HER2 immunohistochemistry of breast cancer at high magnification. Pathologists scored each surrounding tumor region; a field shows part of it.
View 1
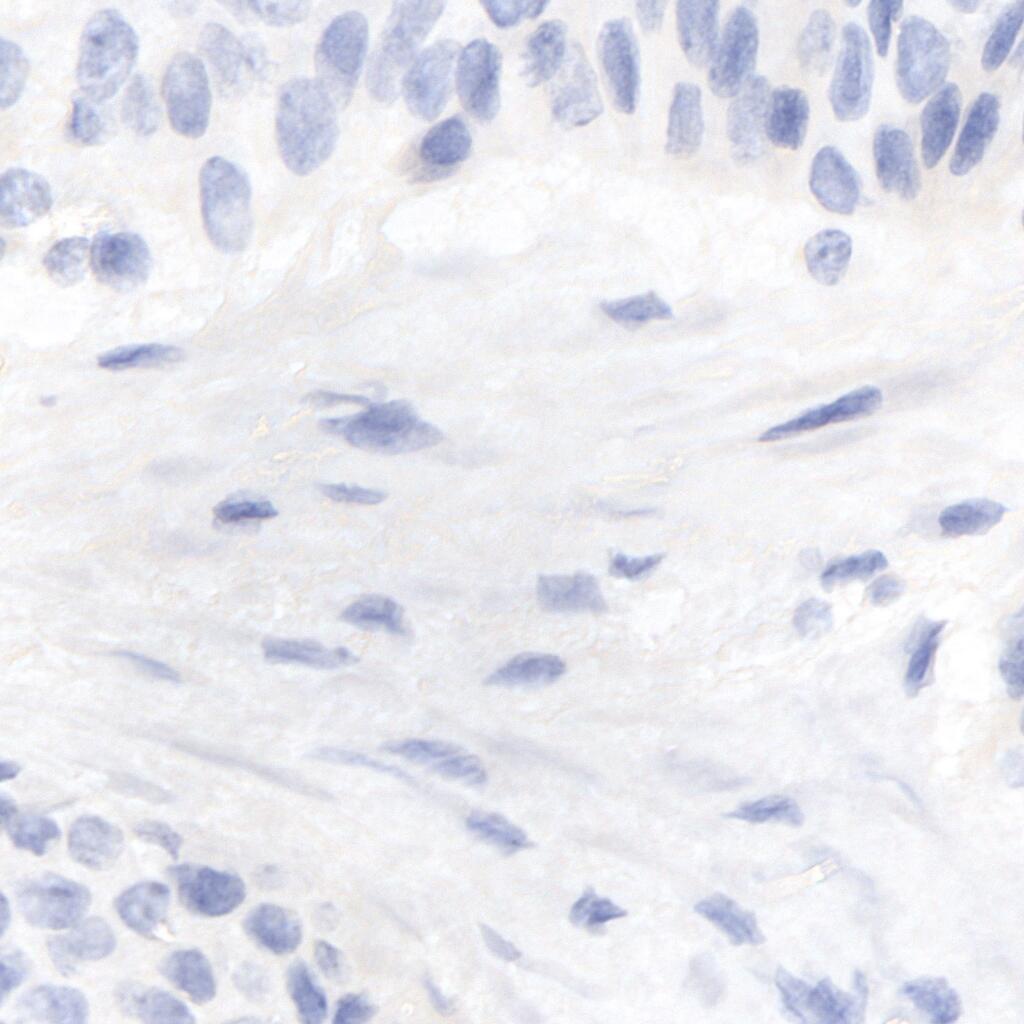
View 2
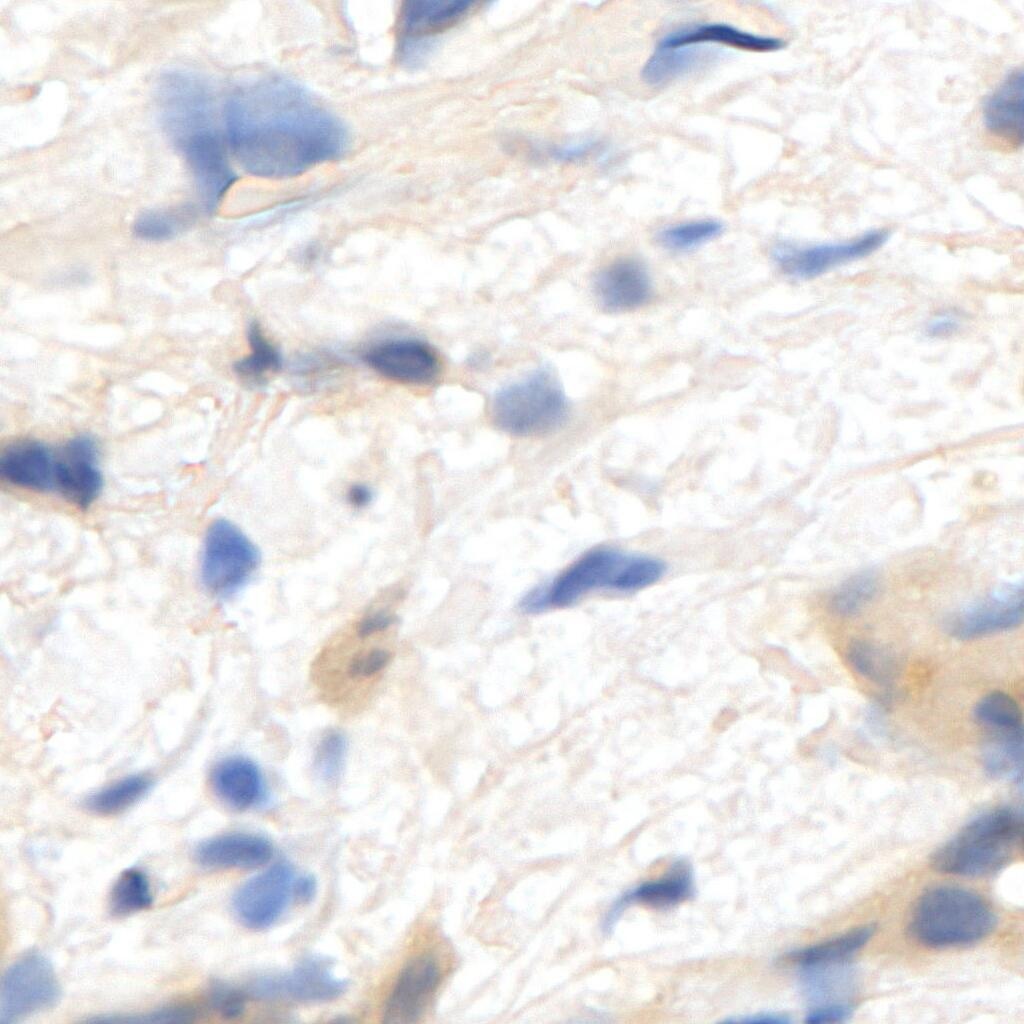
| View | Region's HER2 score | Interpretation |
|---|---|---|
| 1 | 0 | negative |
| 2 | 0 | negative |